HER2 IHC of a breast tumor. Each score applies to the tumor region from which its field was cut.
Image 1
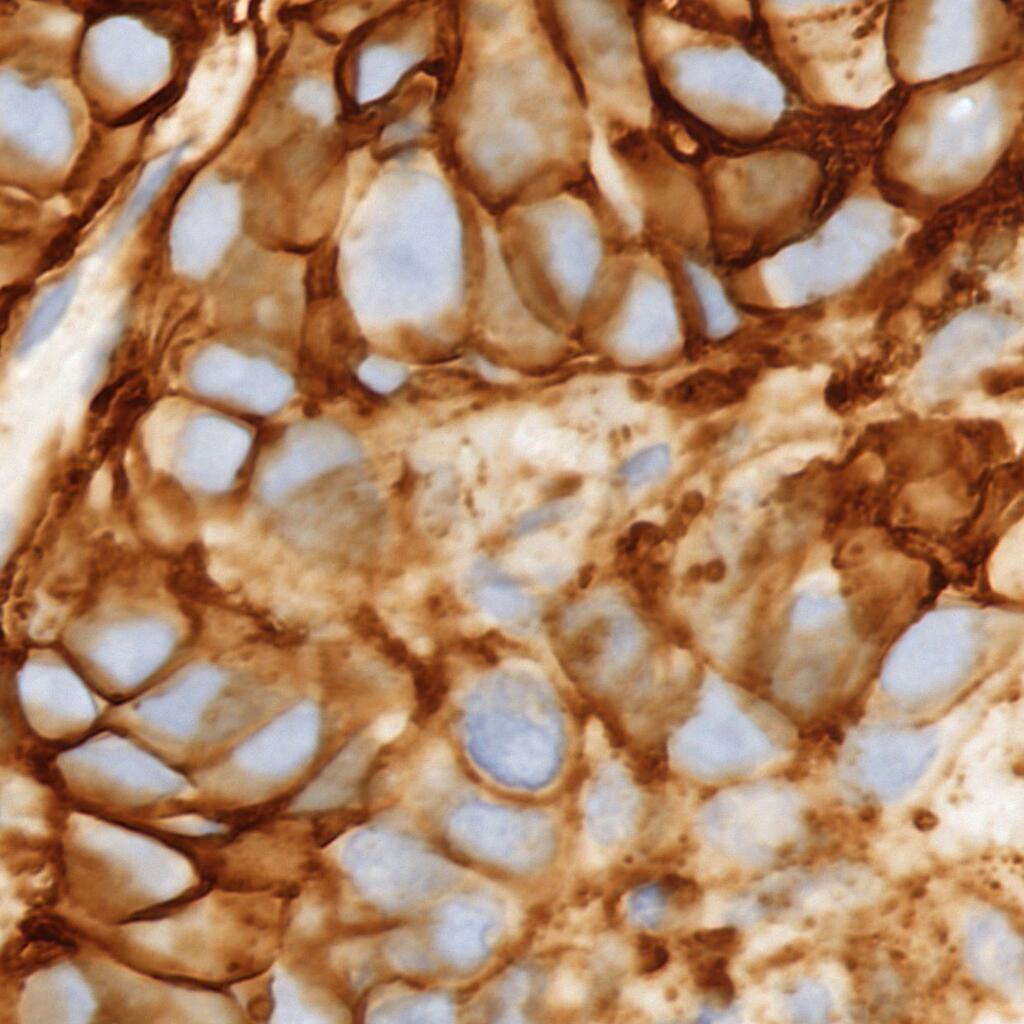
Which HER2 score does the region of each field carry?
The region scores 3+, a score defined as strong, complete circumferential membrane staining in more than 10% of tumor cells. The result is positive.
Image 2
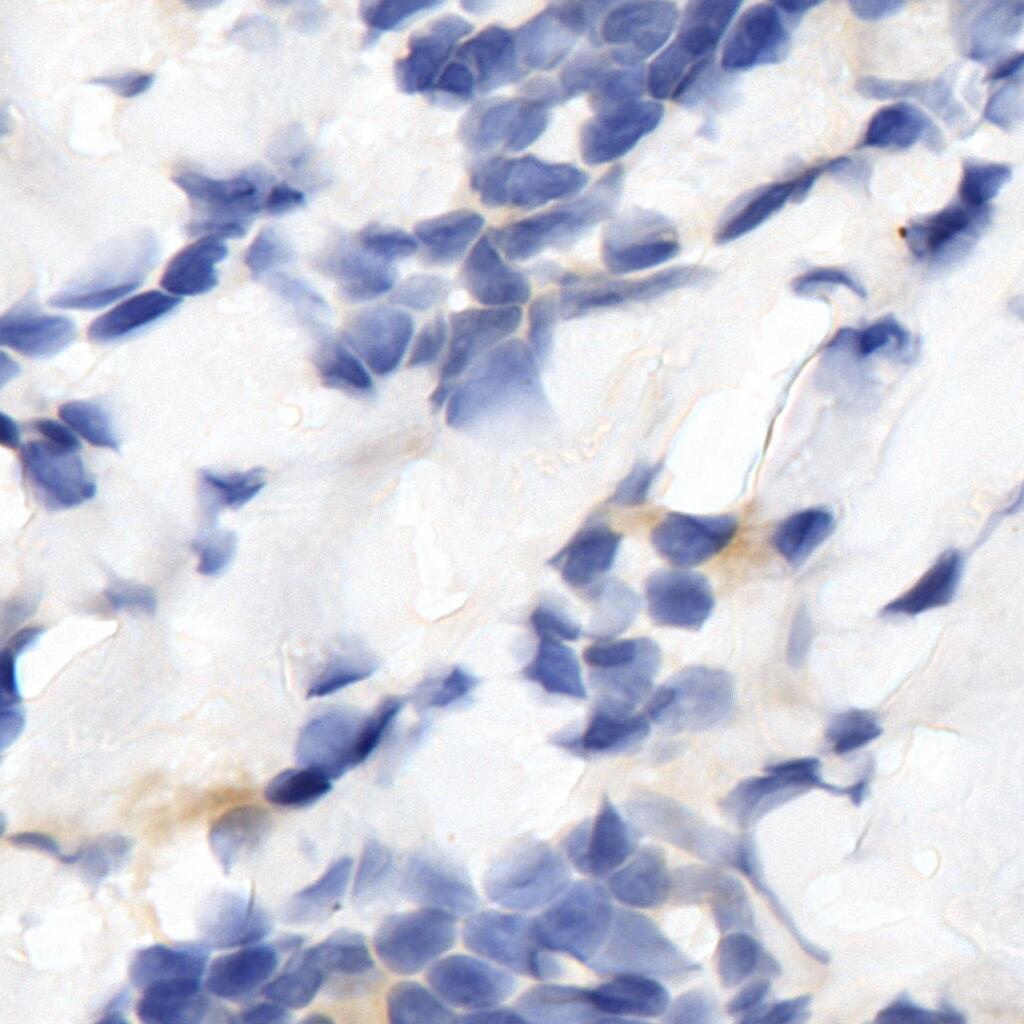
The region scores 0, which is negative.
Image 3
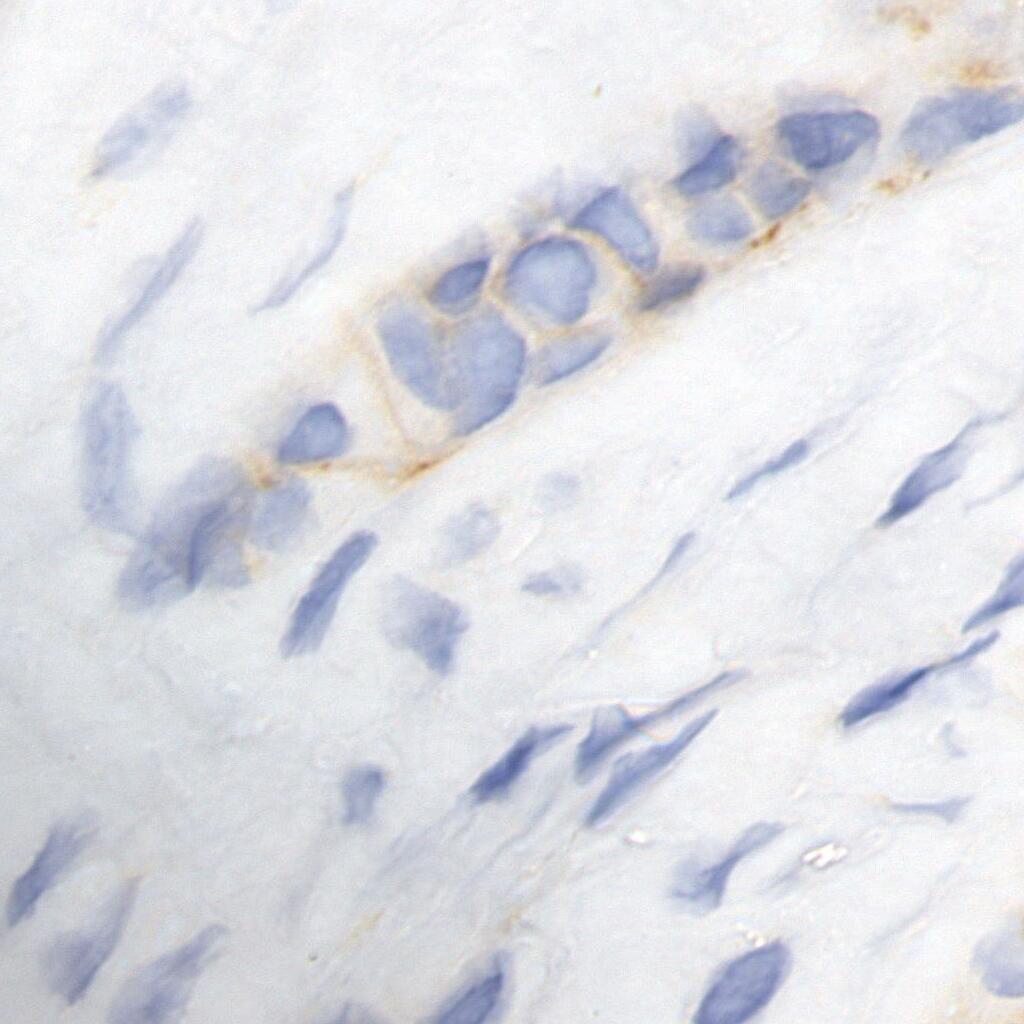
Region's HER2 IHC score: 1+, negative.
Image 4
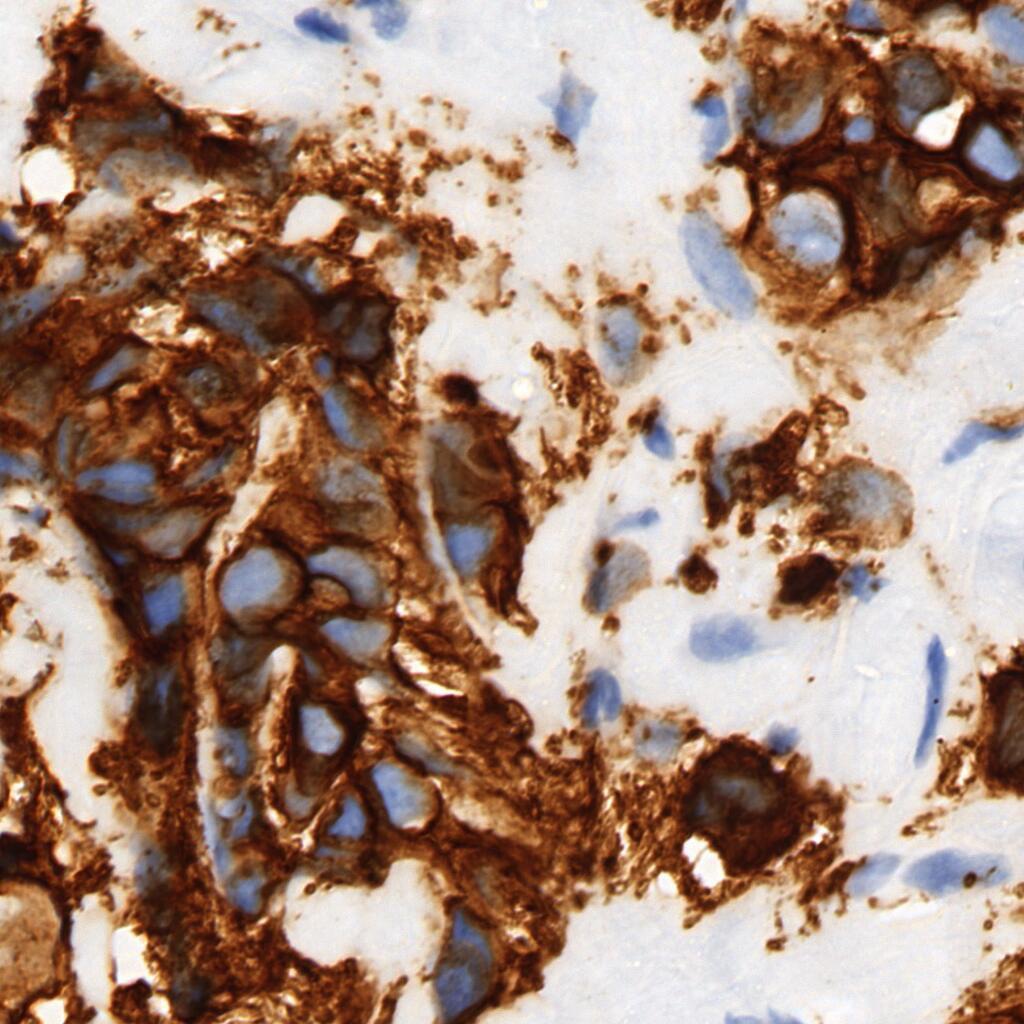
The region scores 3+, a score defined as strong, complete circumferential membrane staining in more than 10% of tumor cells. The result is positive.